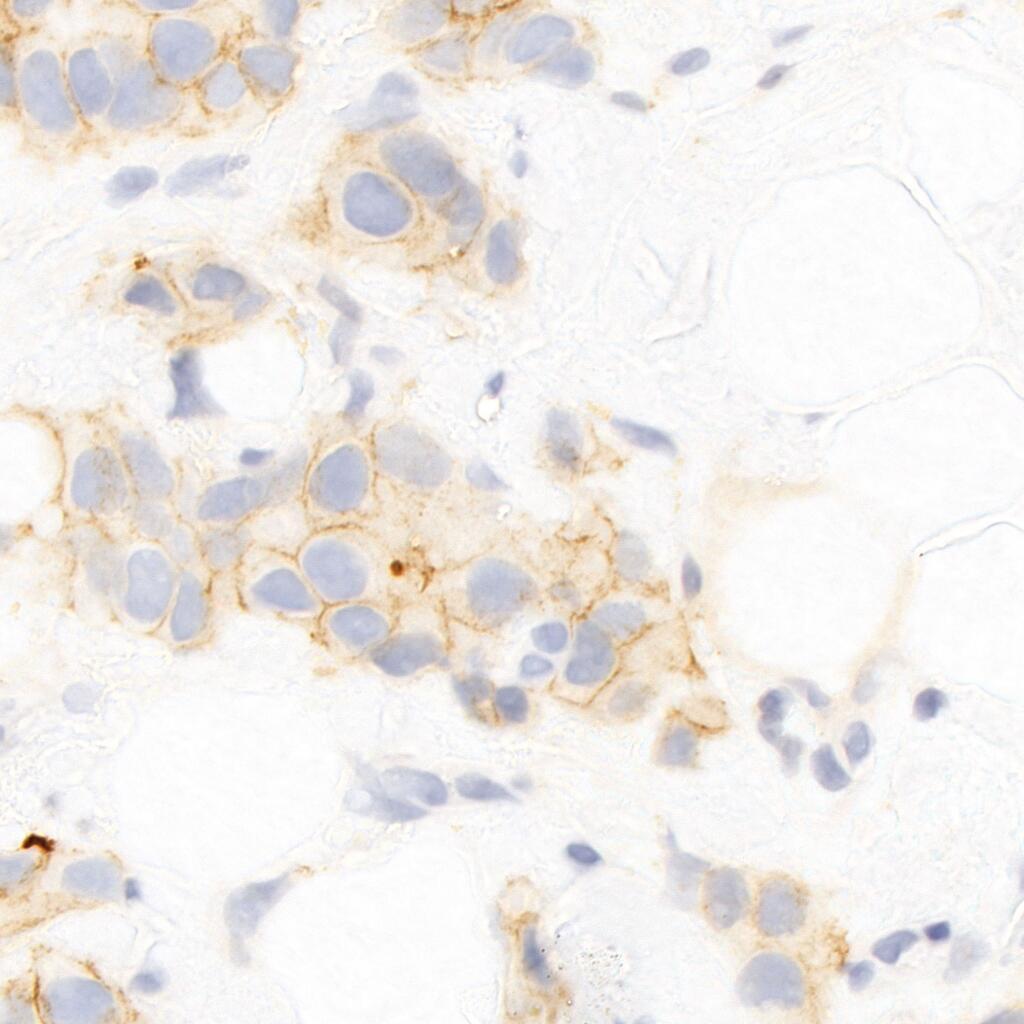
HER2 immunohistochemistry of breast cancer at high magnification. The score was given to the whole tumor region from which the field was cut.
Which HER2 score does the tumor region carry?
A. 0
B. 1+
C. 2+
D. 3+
B. 1+